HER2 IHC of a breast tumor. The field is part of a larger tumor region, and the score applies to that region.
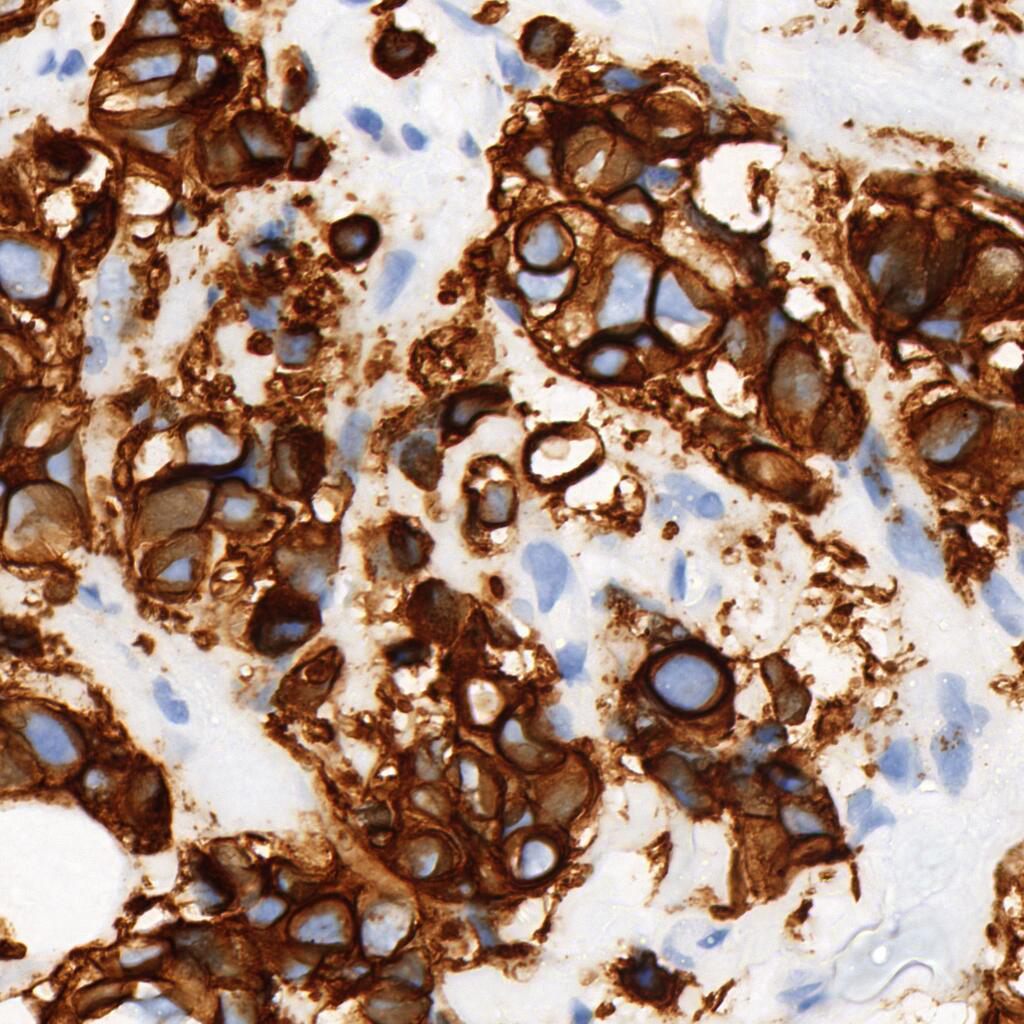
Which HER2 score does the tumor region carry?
HER2 score of the region: 3+, positive.